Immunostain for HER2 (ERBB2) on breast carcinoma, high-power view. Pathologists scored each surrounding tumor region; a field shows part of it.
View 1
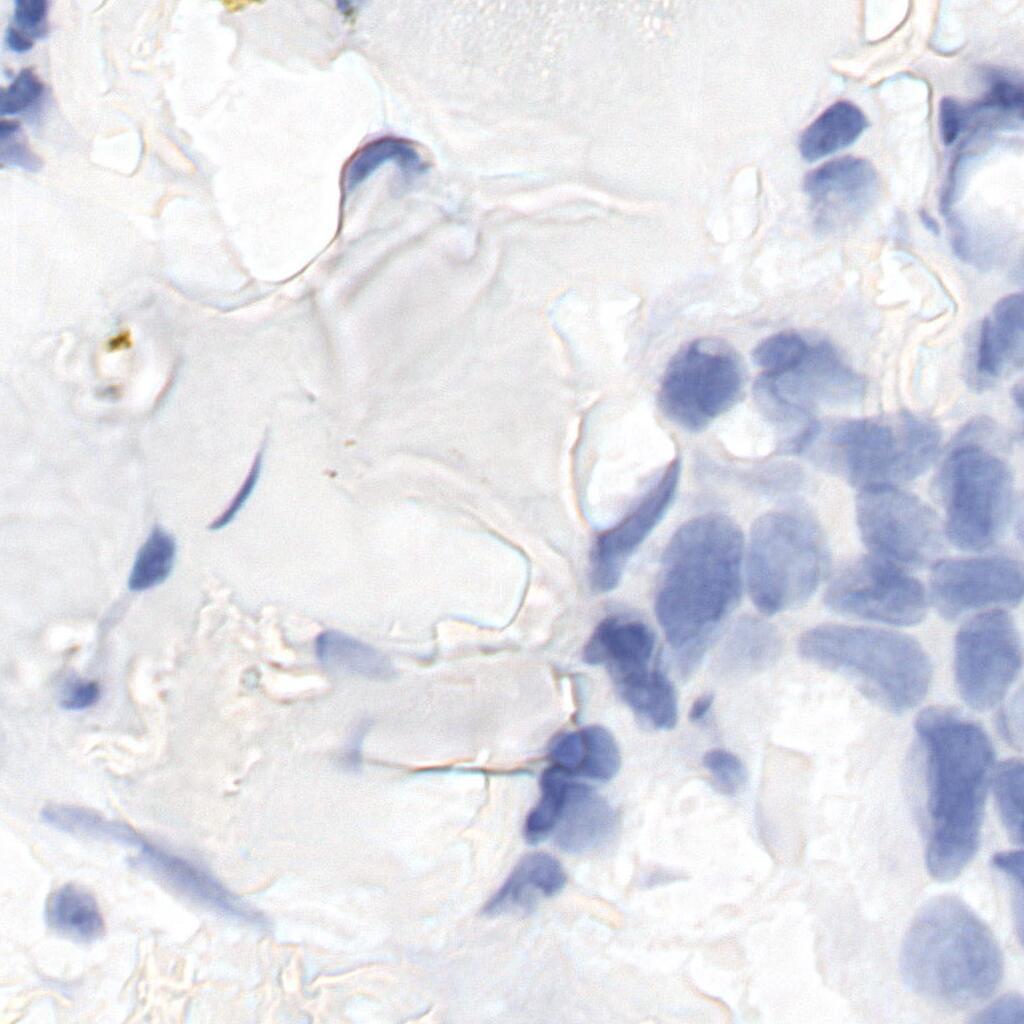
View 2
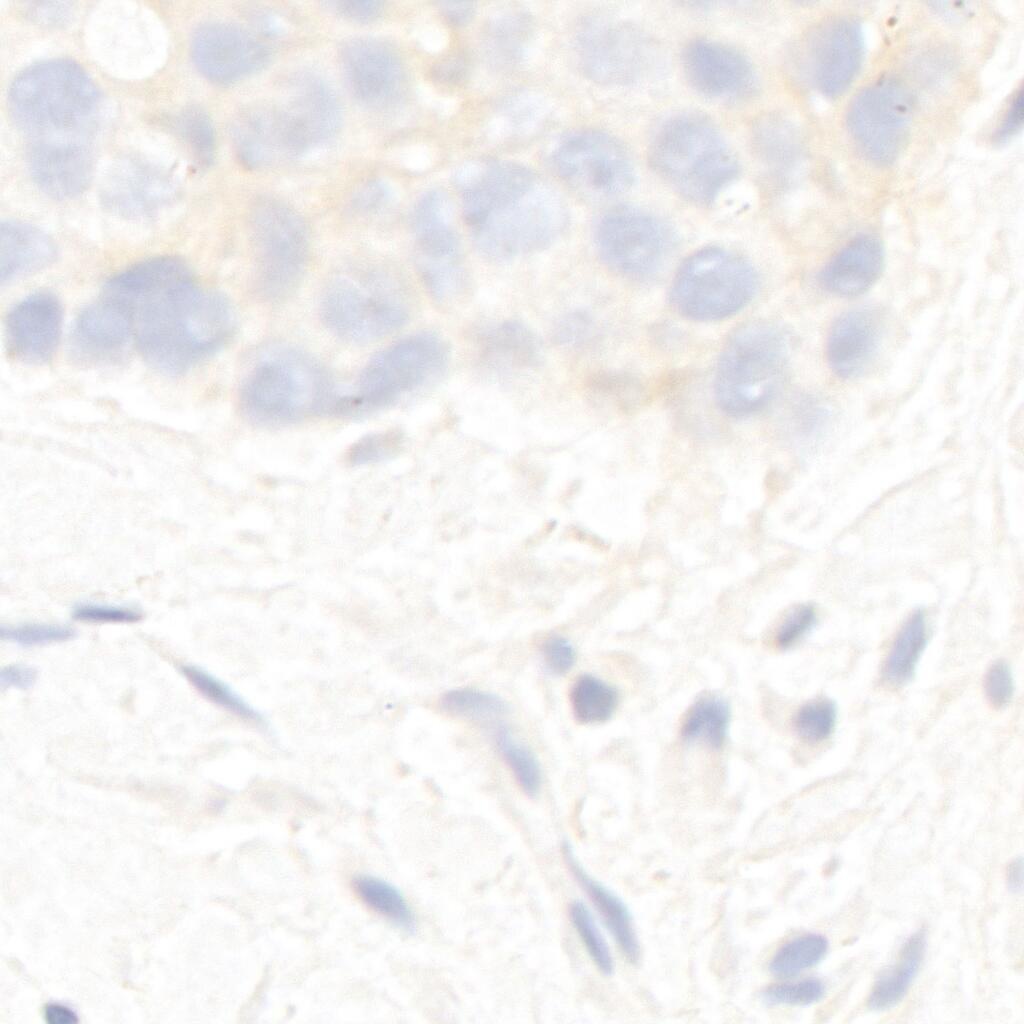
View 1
Region's HER2 IHC score: 0
Interpretation: negative
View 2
IHC score of the tumor region: 0
Interpretation: negative